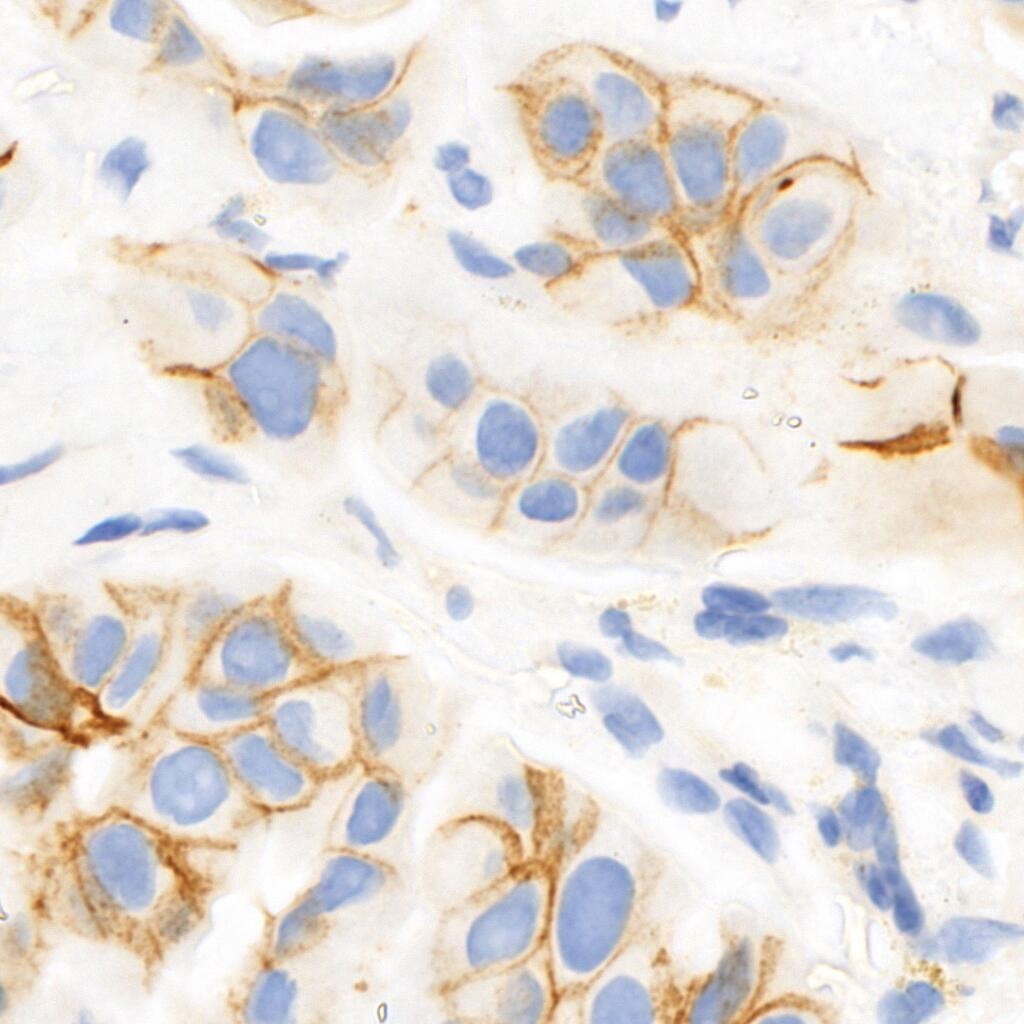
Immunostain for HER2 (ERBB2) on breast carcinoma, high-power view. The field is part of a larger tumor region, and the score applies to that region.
HER2 score of the region: 2+, equivocal.